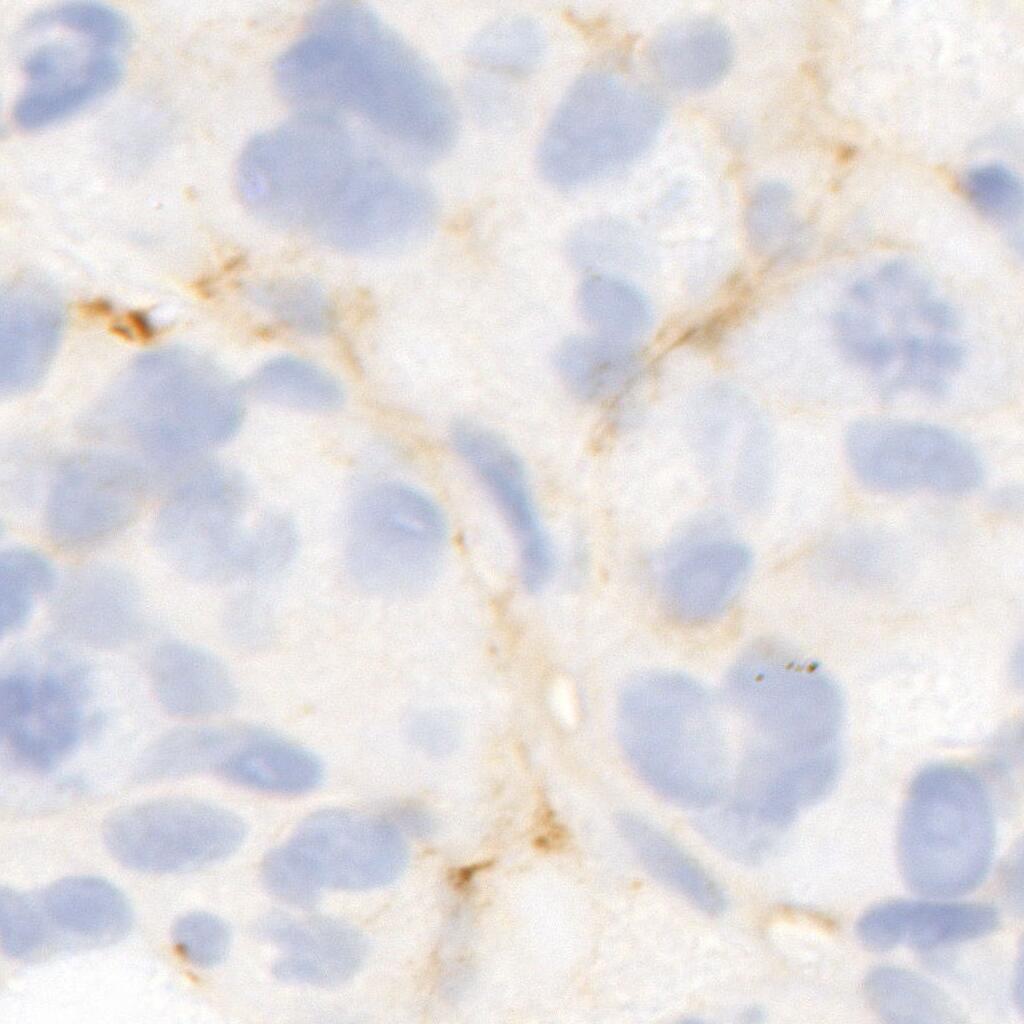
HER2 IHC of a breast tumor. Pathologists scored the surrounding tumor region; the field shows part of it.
Region's HER2 IHC score: 1+ (negative).